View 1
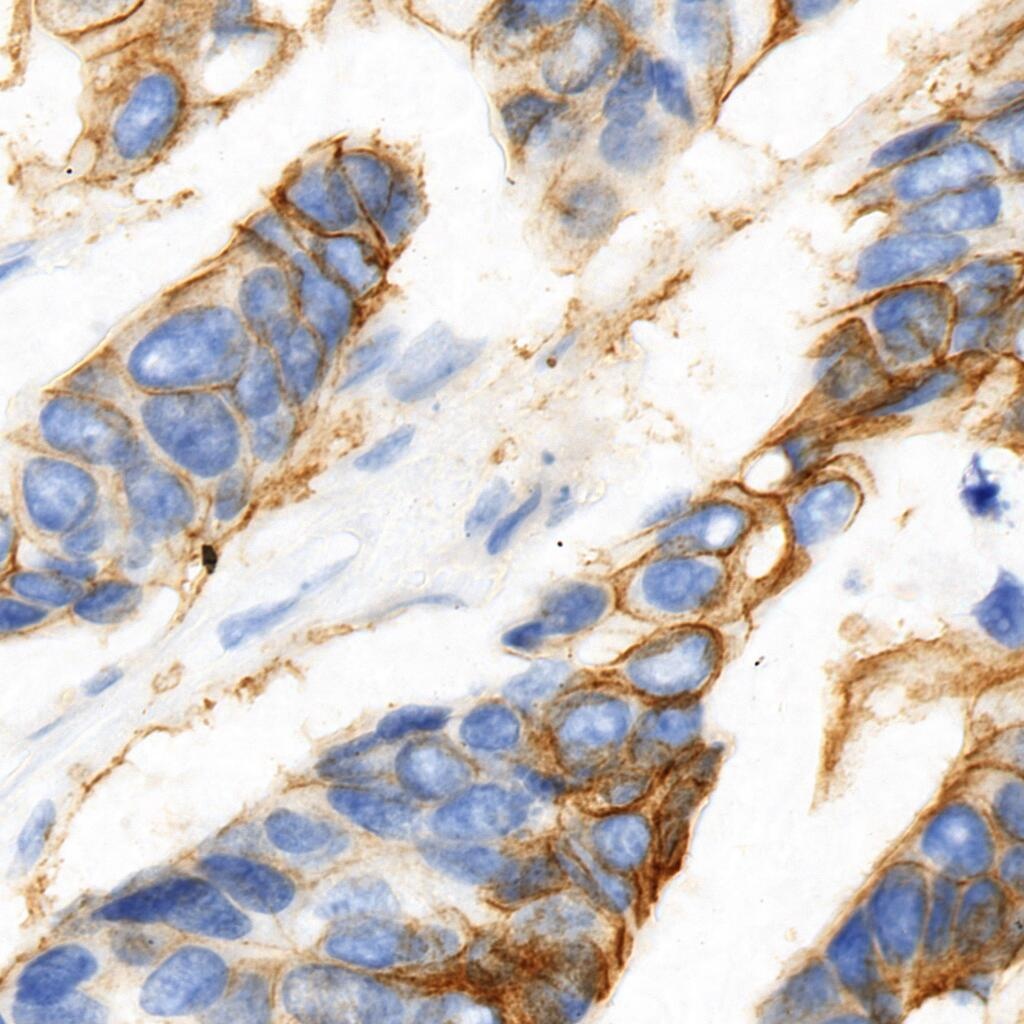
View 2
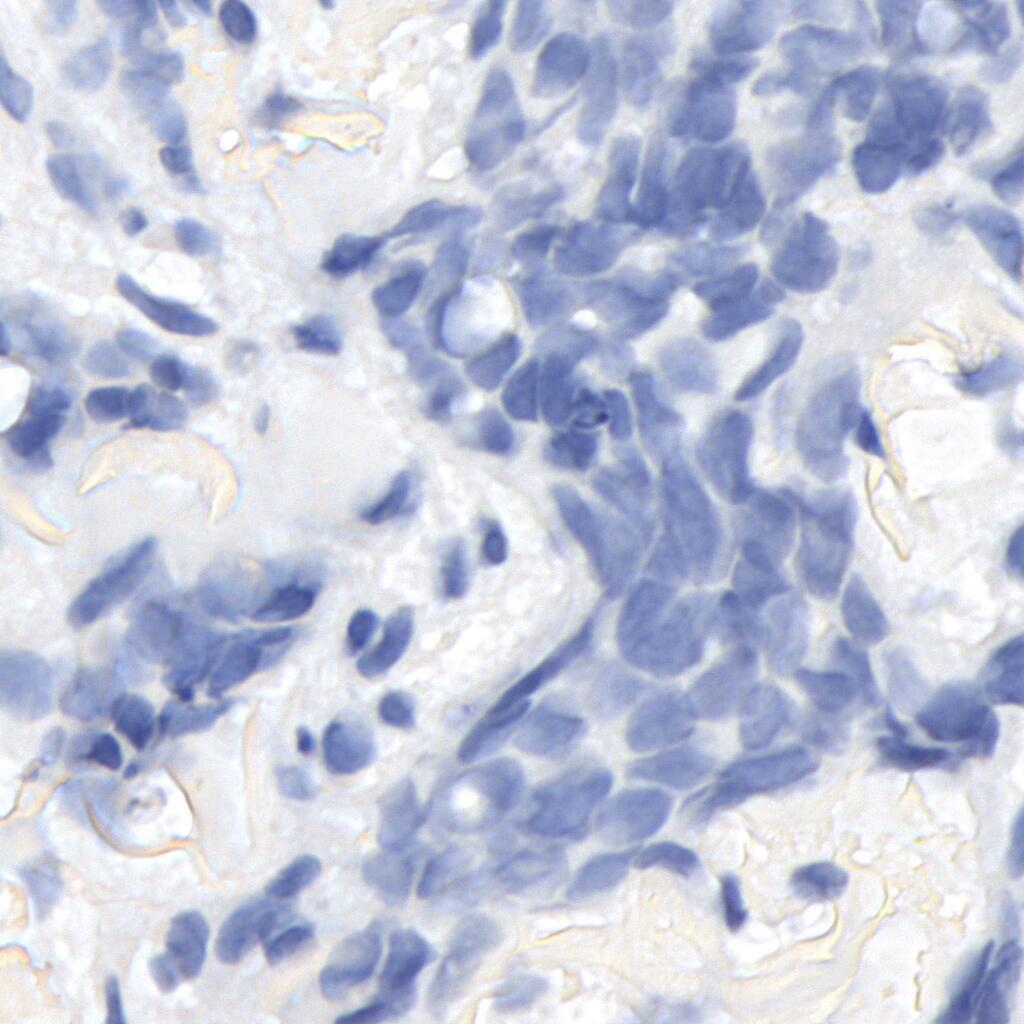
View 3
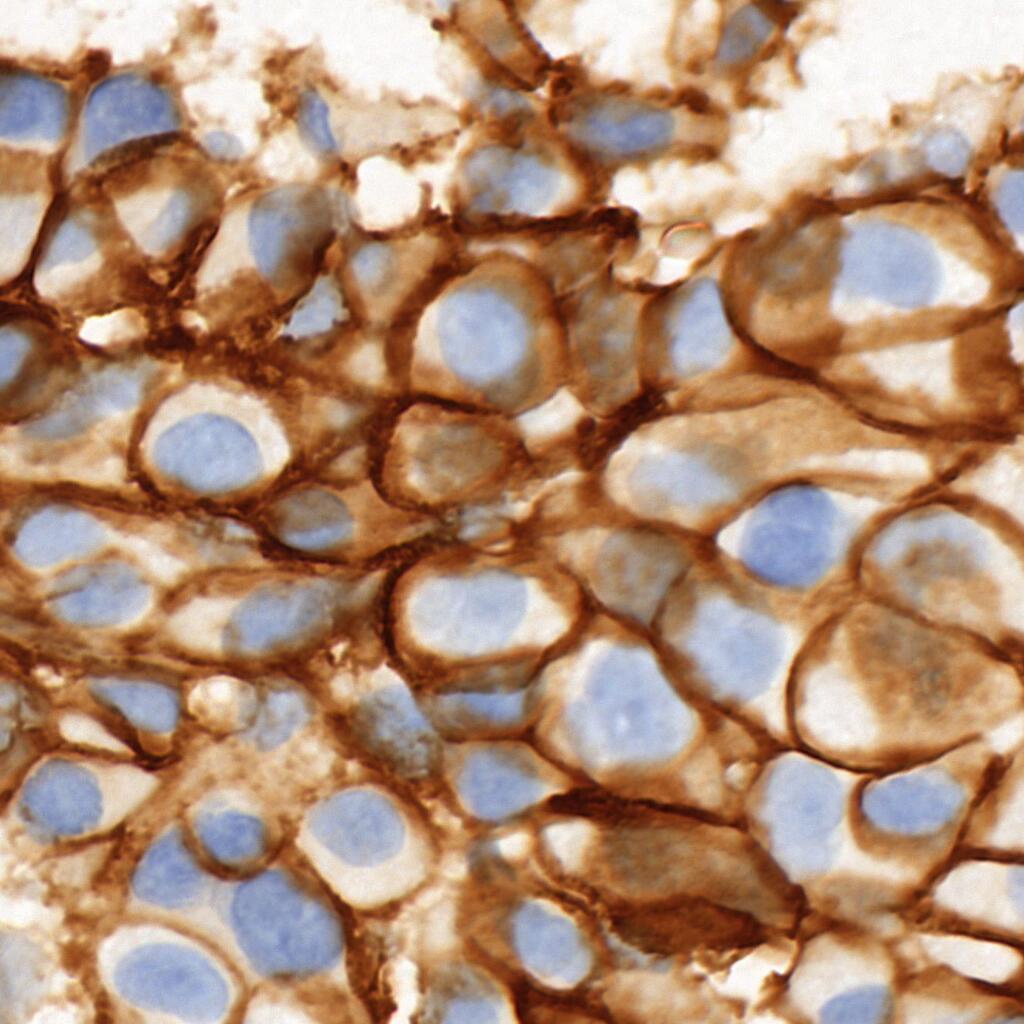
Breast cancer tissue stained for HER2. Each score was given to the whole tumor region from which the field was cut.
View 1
{"region_her2_ihc_score": "2+", "interpretation": "equivocal"}
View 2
{"region_her2_score": "0", "interpretation": "negative"}
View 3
{"region_her2_ihc_score": "3+", "interpretation": "positive"}